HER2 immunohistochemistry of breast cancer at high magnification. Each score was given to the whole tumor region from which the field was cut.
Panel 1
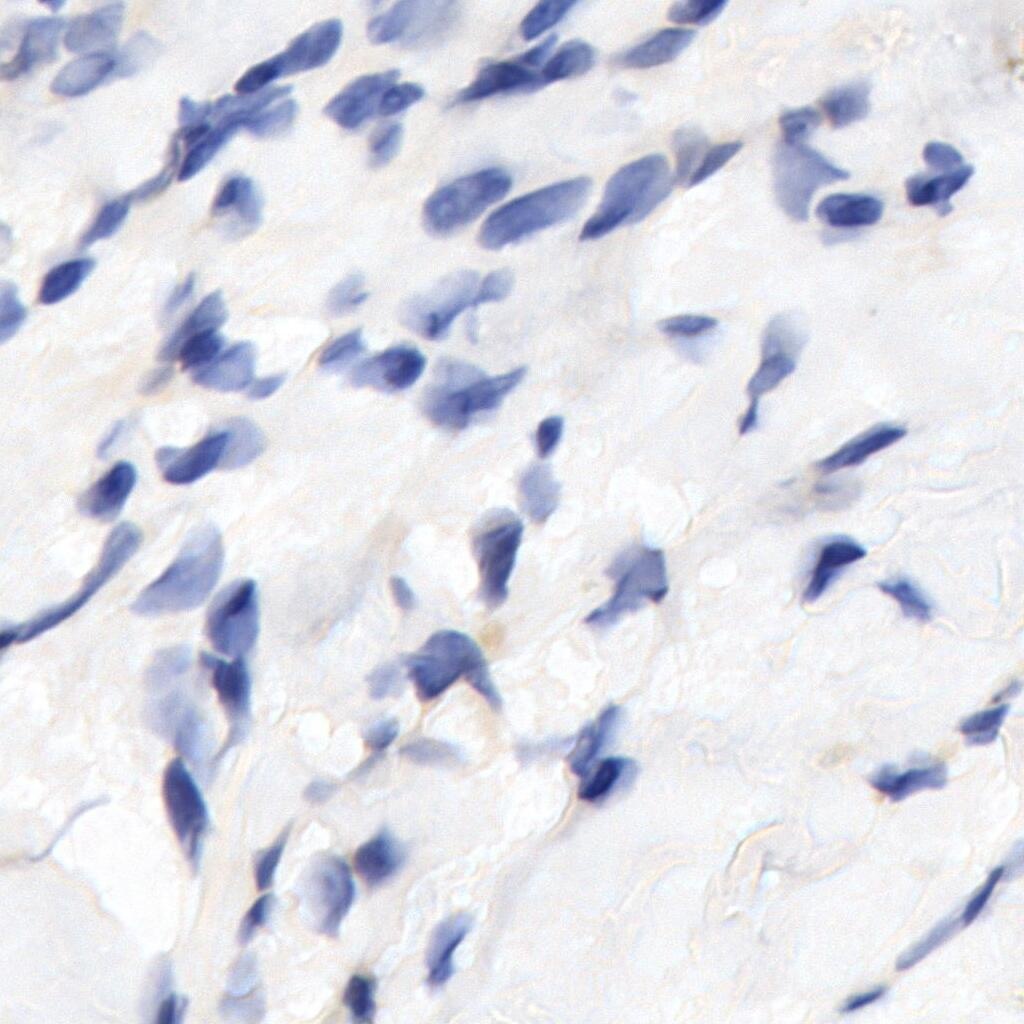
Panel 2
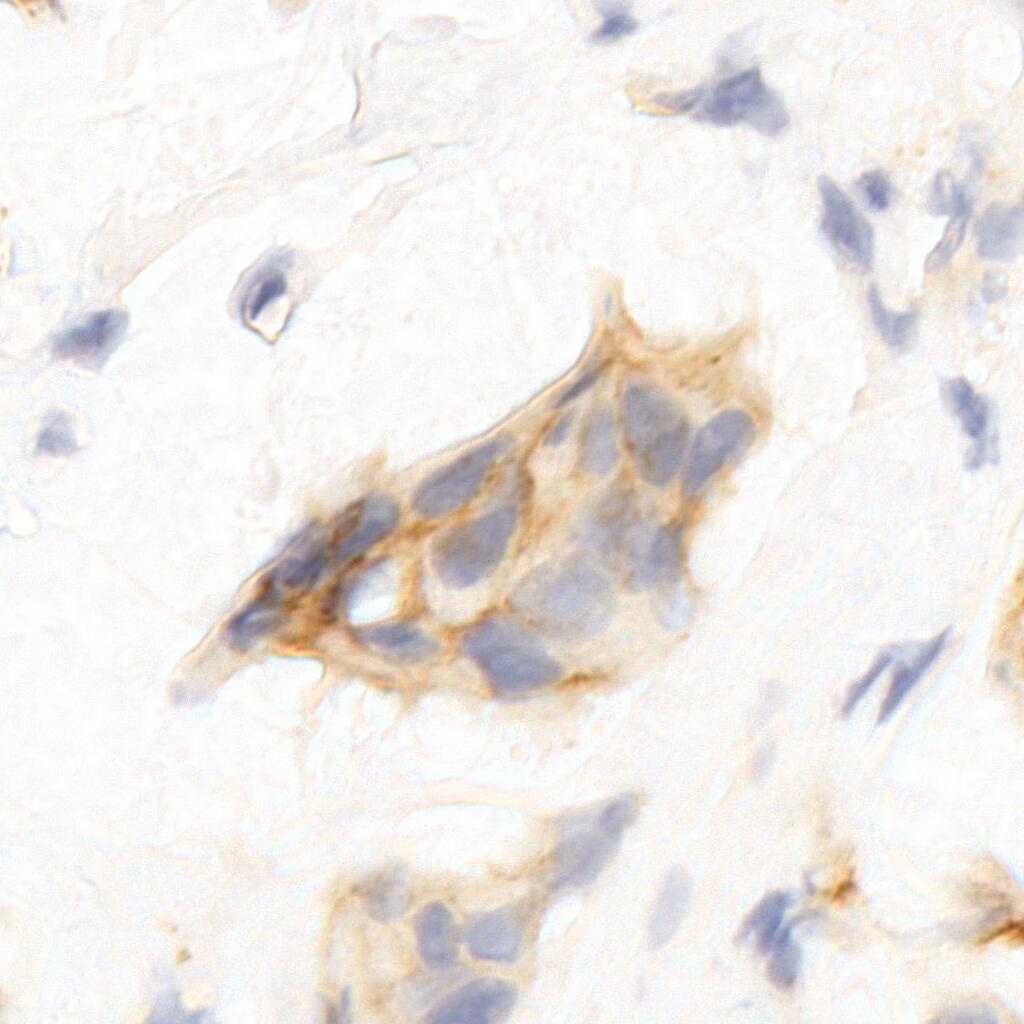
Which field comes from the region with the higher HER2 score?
The region of Panel 2 (1+) scores higher than the region of Panel 1 (0).
Panel 1: negative.
Panel 2: negative.